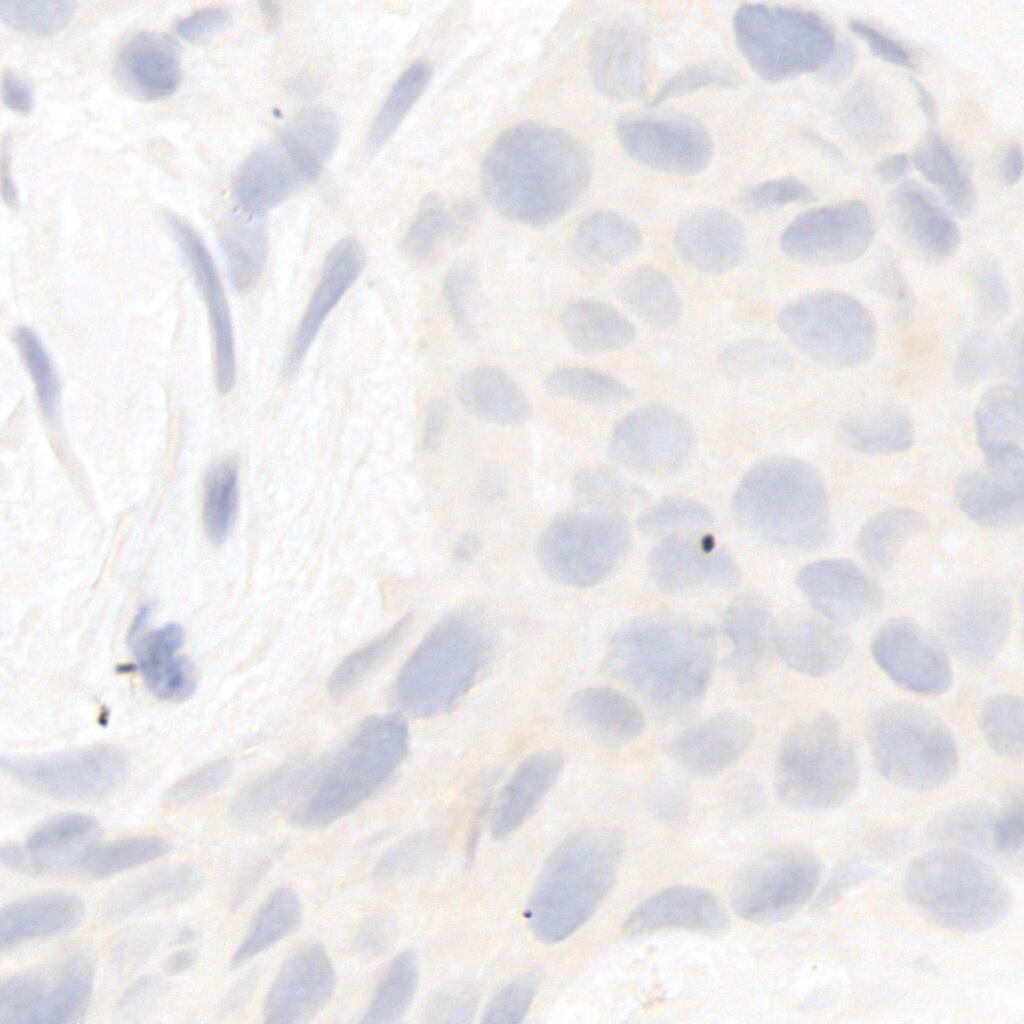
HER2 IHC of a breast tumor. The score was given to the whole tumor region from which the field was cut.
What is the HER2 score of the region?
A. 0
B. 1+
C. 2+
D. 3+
A. 0